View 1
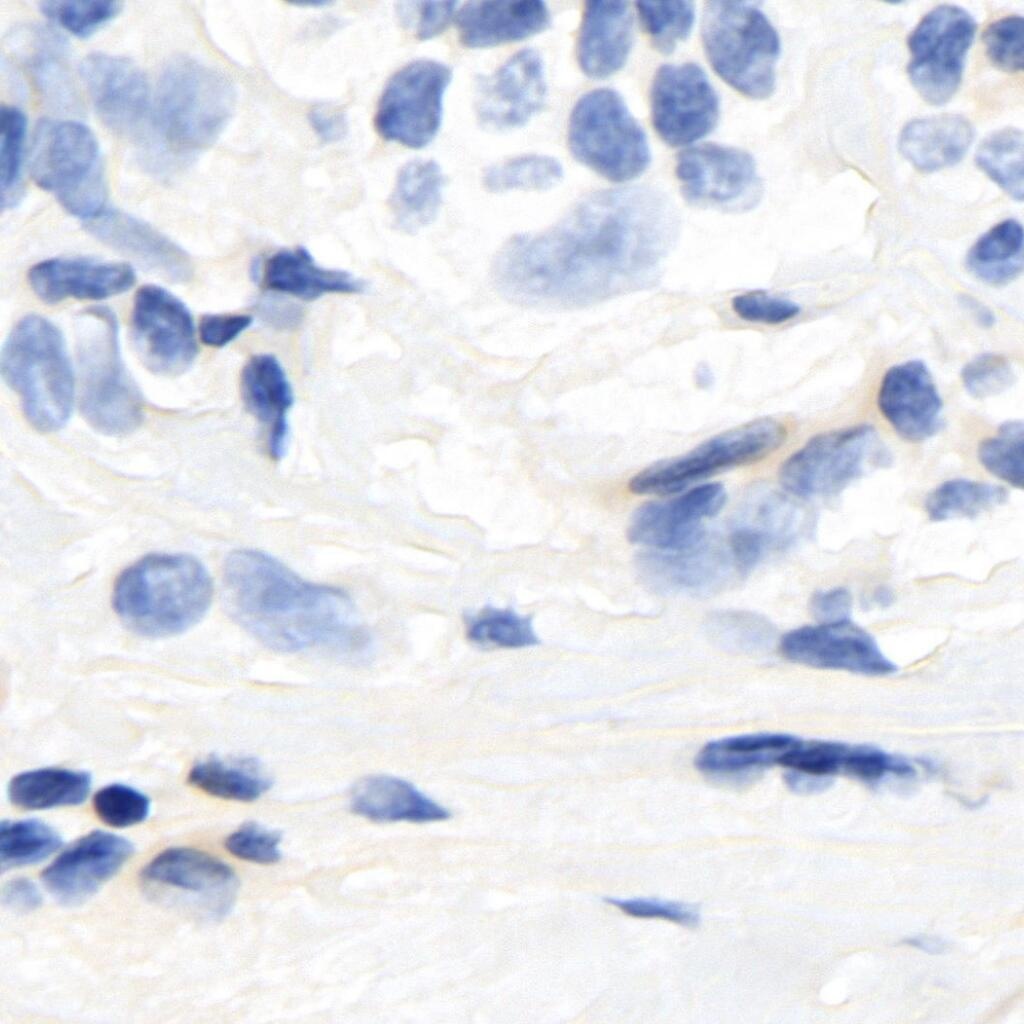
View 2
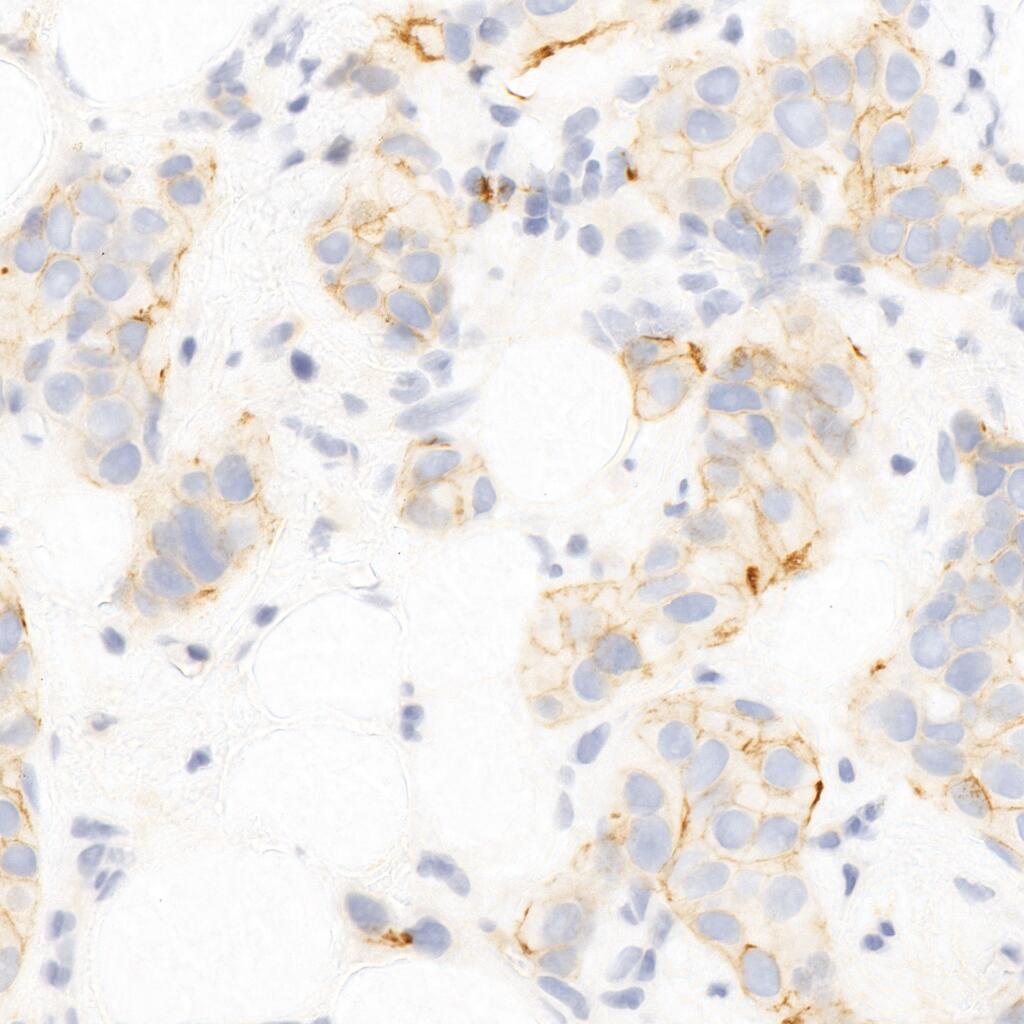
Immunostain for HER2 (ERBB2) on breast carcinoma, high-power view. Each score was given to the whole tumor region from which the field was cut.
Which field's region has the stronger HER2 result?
The region of View 2 (1+) scores higher than the region of View 1 (0).
View 1: negative.
View 2: negative.